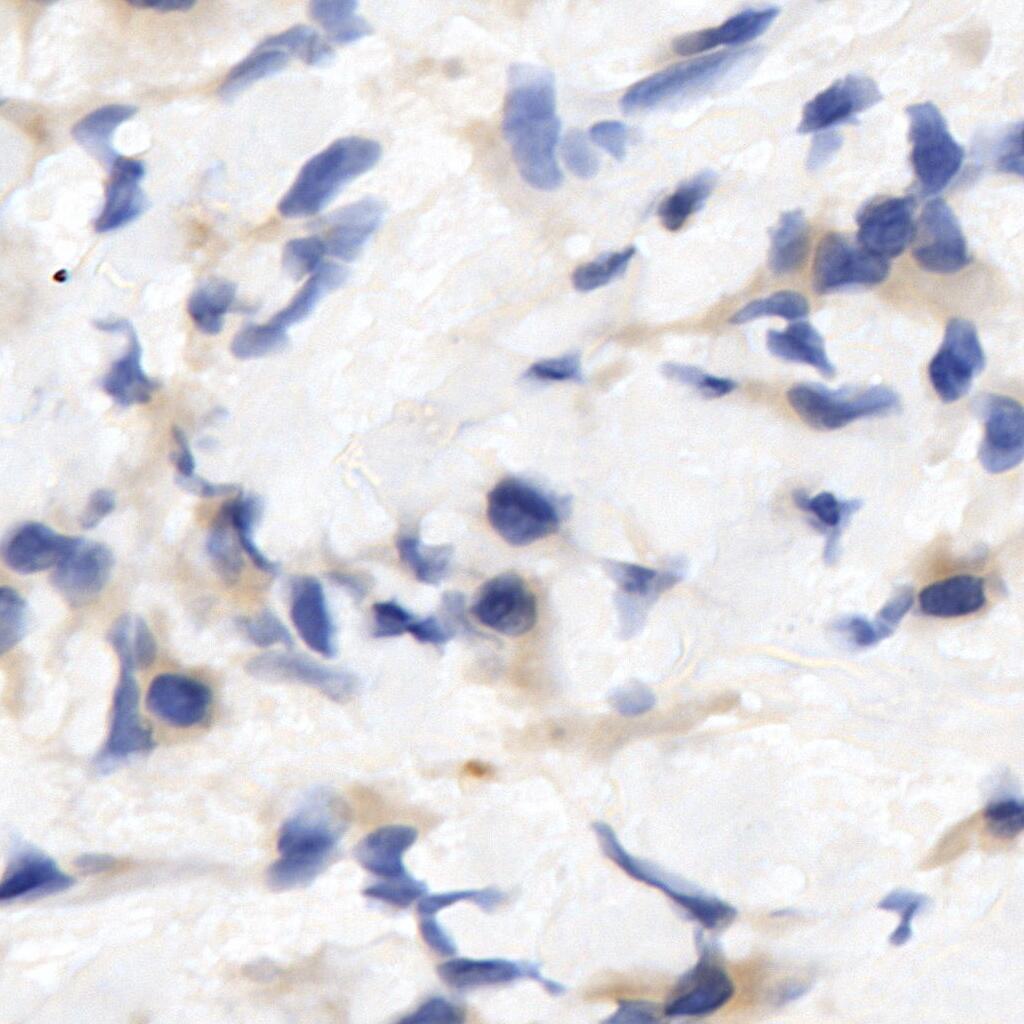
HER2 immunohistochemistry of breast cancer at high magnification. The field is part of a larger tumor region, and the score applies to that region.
Region's HER2 IHC score: 0
Interpretation: negative